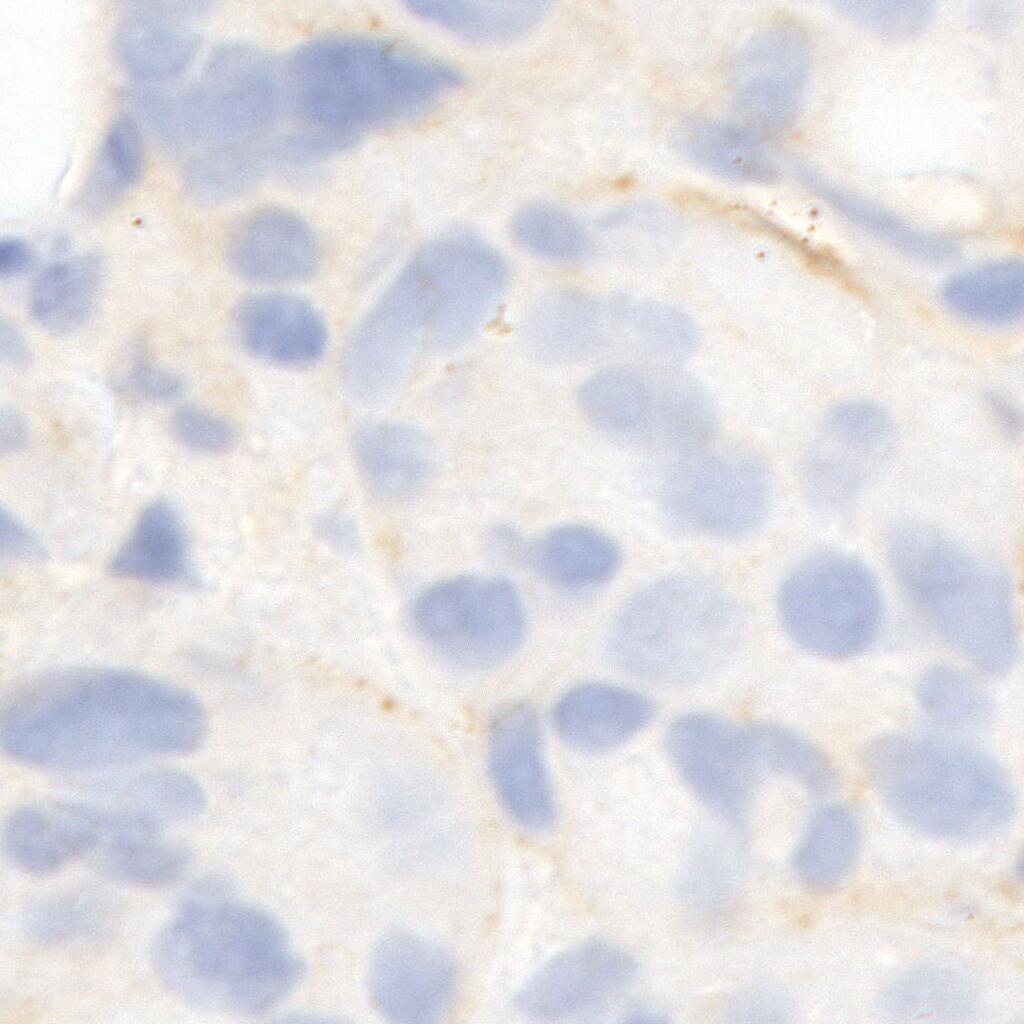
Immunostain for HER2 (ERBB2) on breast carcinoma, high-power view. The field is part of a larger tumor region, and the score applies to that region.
HER2 score of the region: 1+
Interpretation: negative